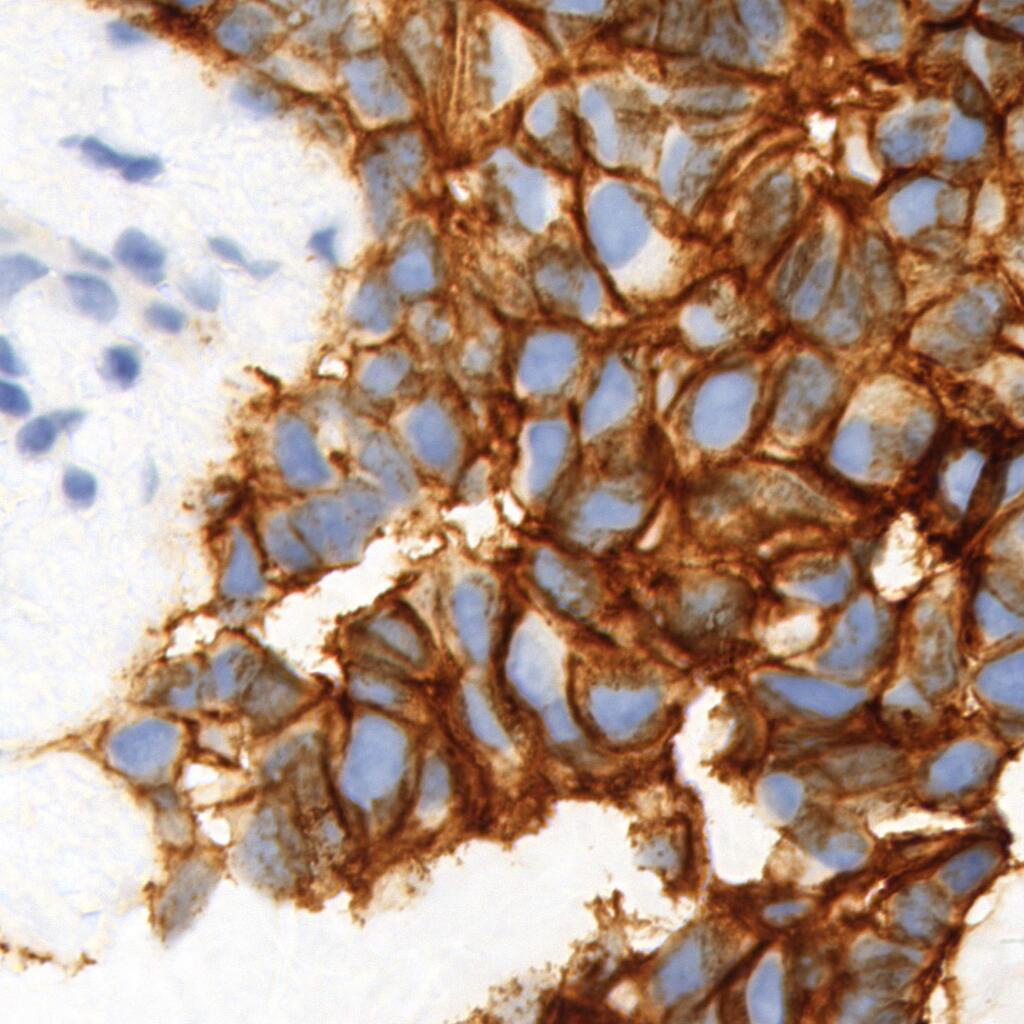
Breast carcinoma, HER2 immunostain.
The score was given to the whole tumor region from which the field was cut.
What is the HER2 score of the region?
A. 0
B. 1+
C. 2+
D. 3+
D. 3+